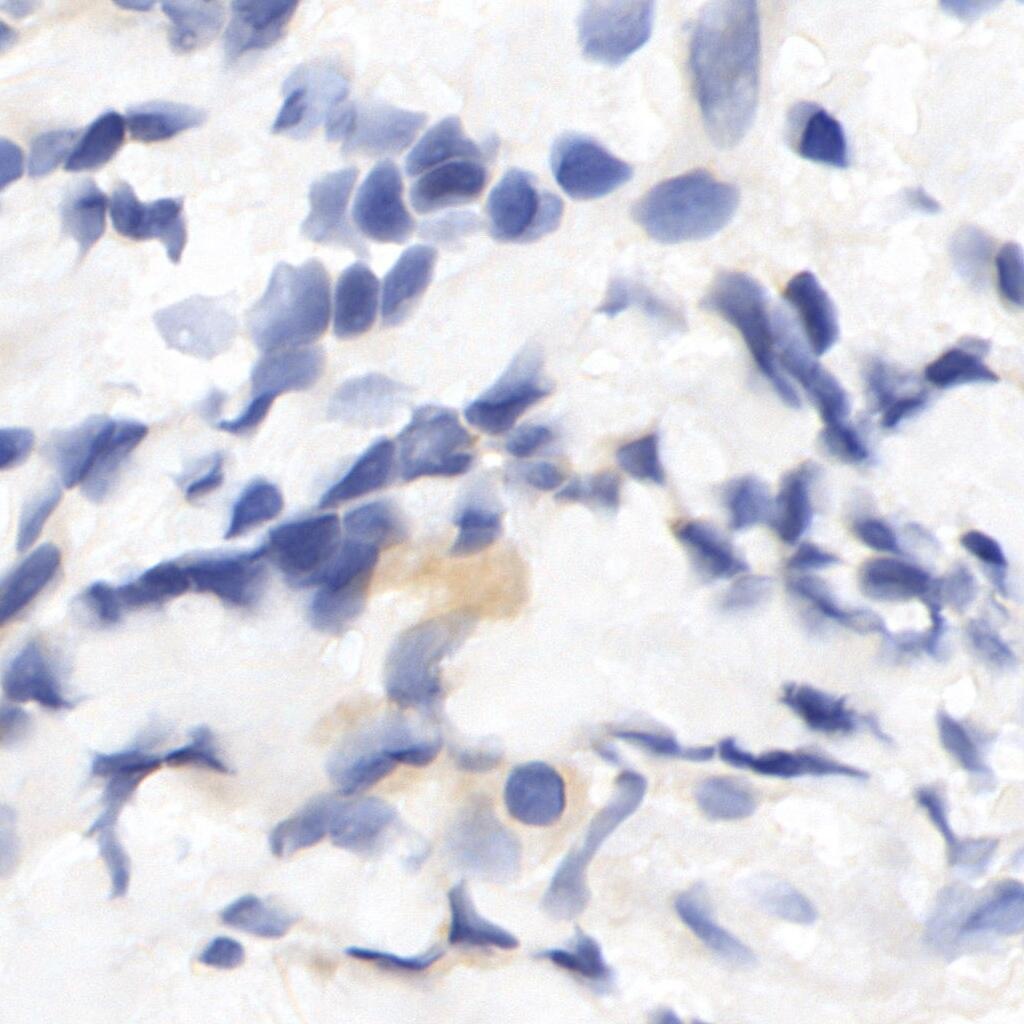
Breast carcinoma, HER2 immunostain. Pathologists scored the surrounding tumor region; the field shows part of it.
Region's HER2 IHC score: 0 (negative). One field does not decide a patient's score, which is read over all tumor cells in the specimen.